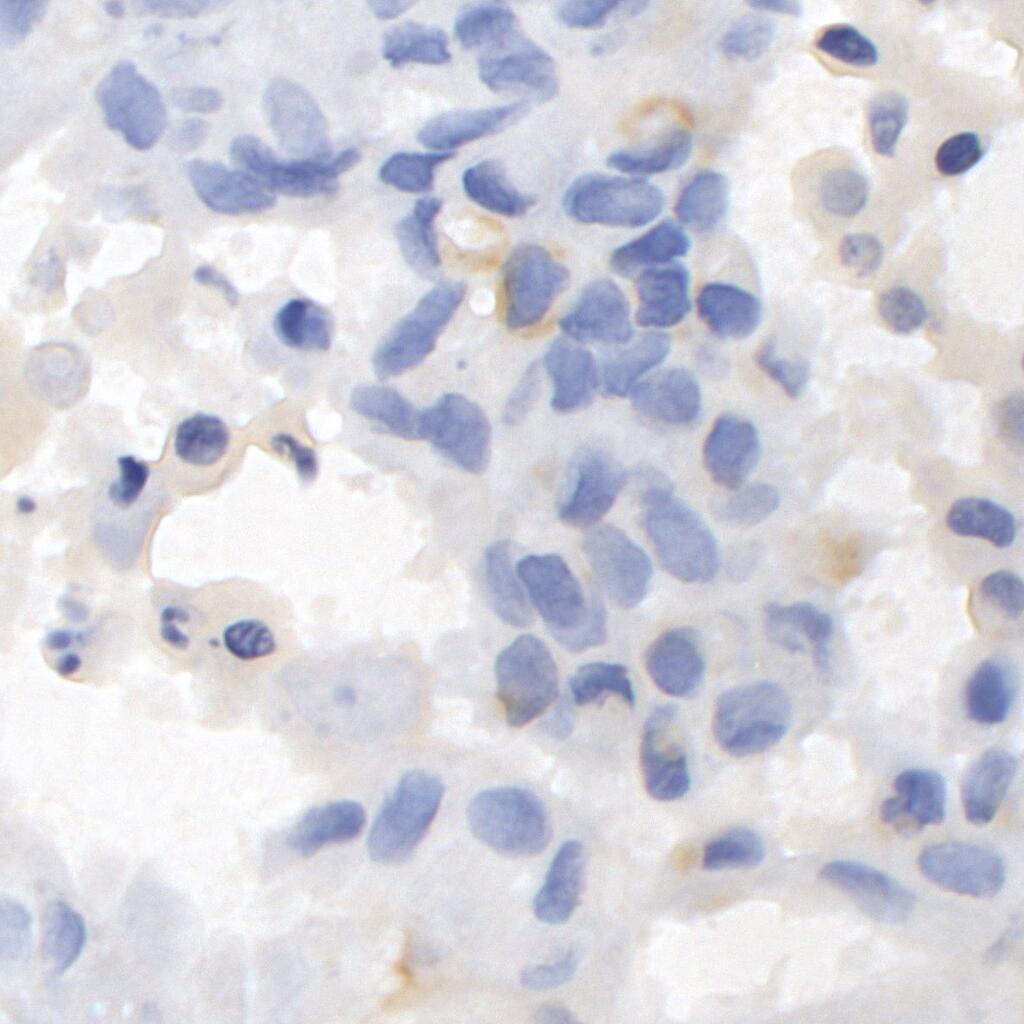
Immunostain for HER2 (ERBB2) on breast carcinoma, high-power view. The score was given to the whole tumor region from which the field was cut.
HER2 score of the region: 0, negative.